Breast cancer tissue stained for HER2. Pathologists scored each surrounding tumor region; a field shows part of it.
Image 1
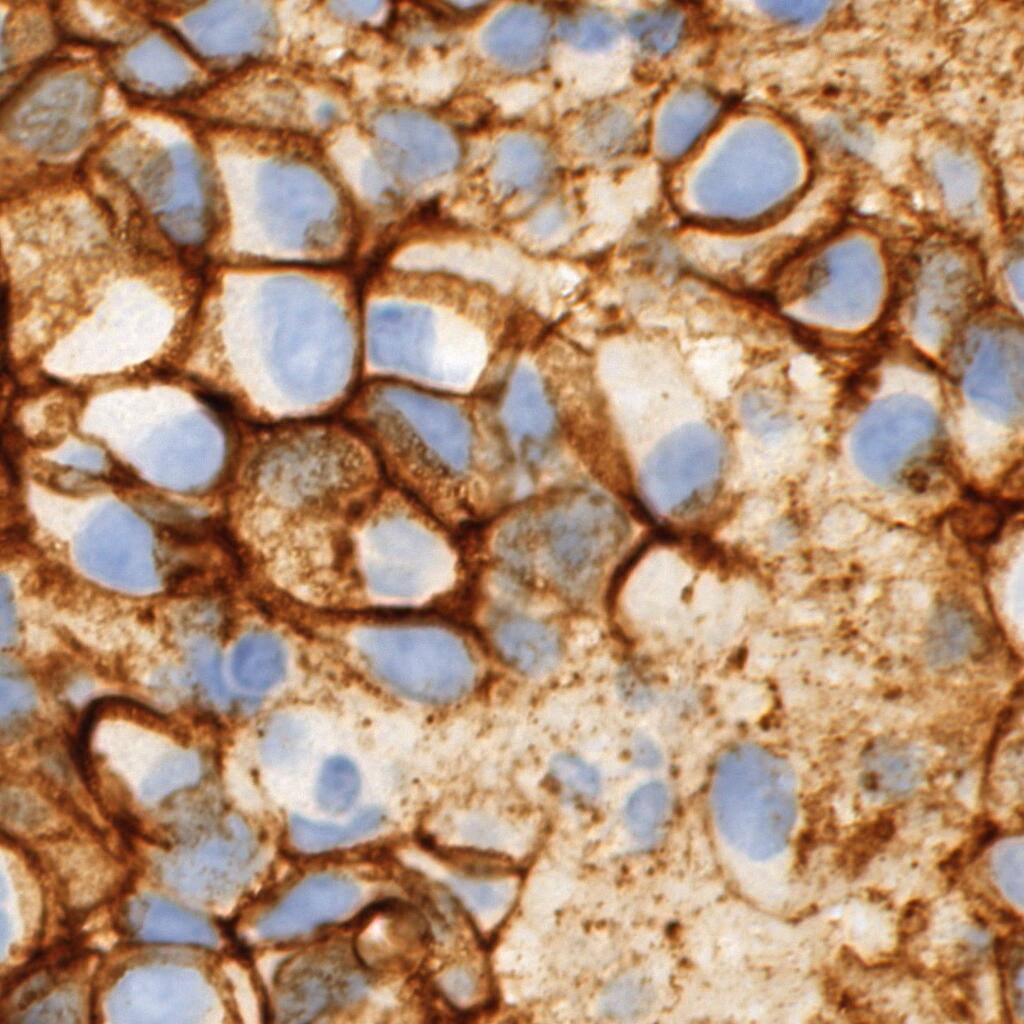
The region scores 3+, which is positive.
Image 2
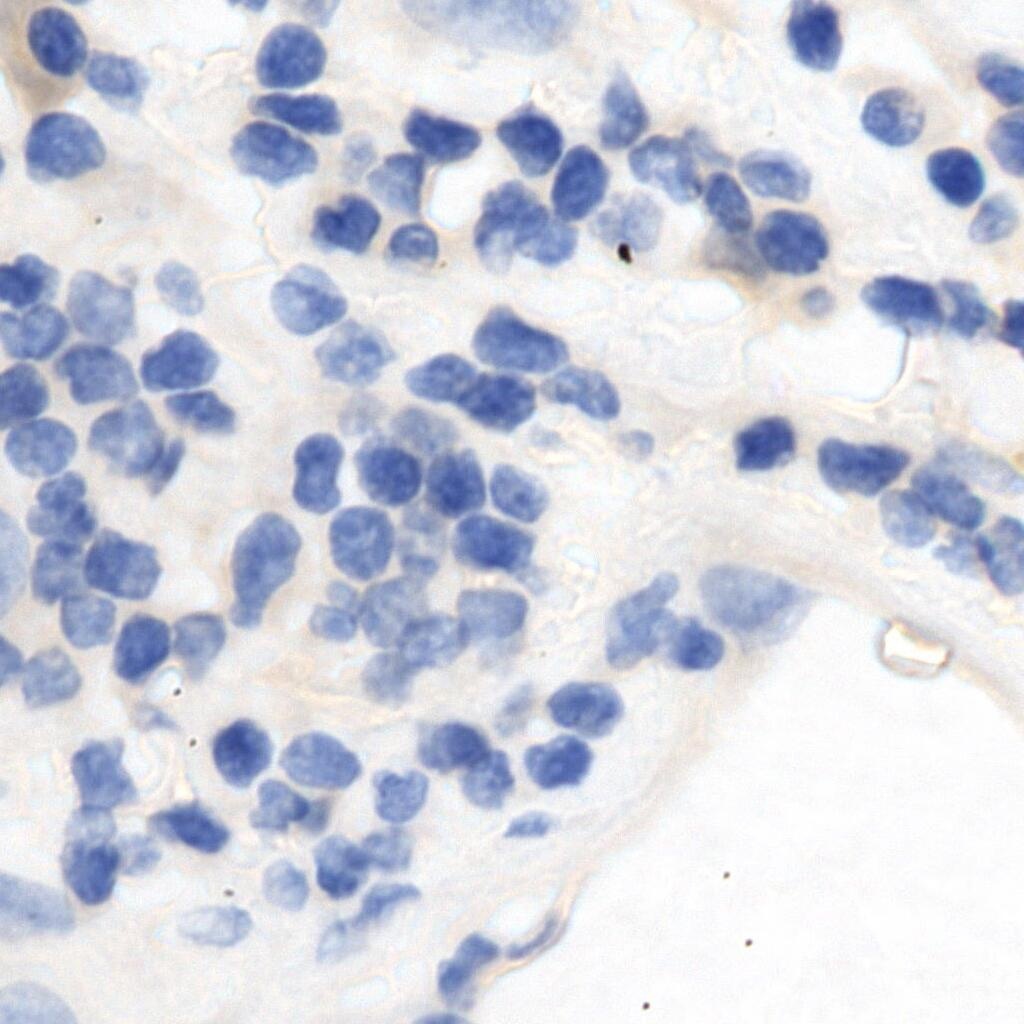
IHC score of the tumor region: 0 (negative).
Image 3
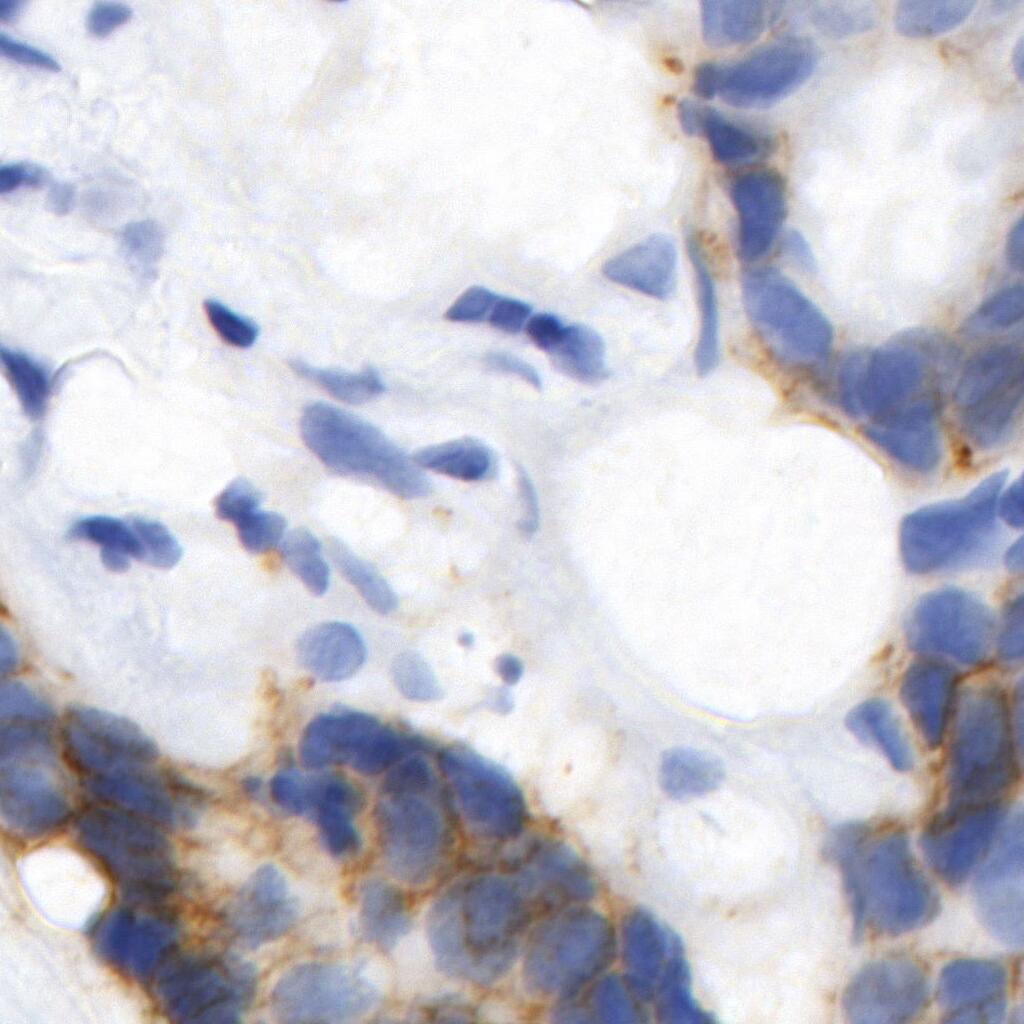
Region's HER2 IHC score: 1+, negative.
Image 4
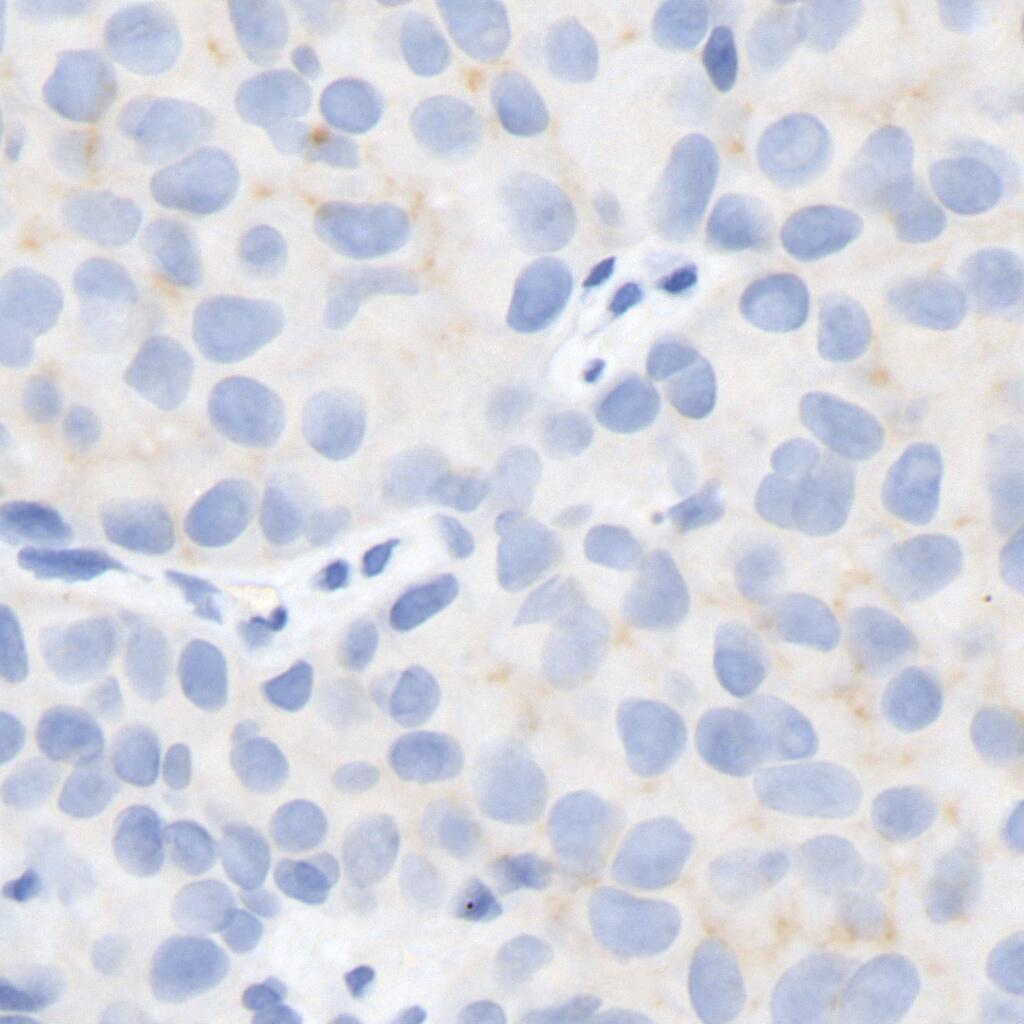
HER2 score of the region: 0 (negative).